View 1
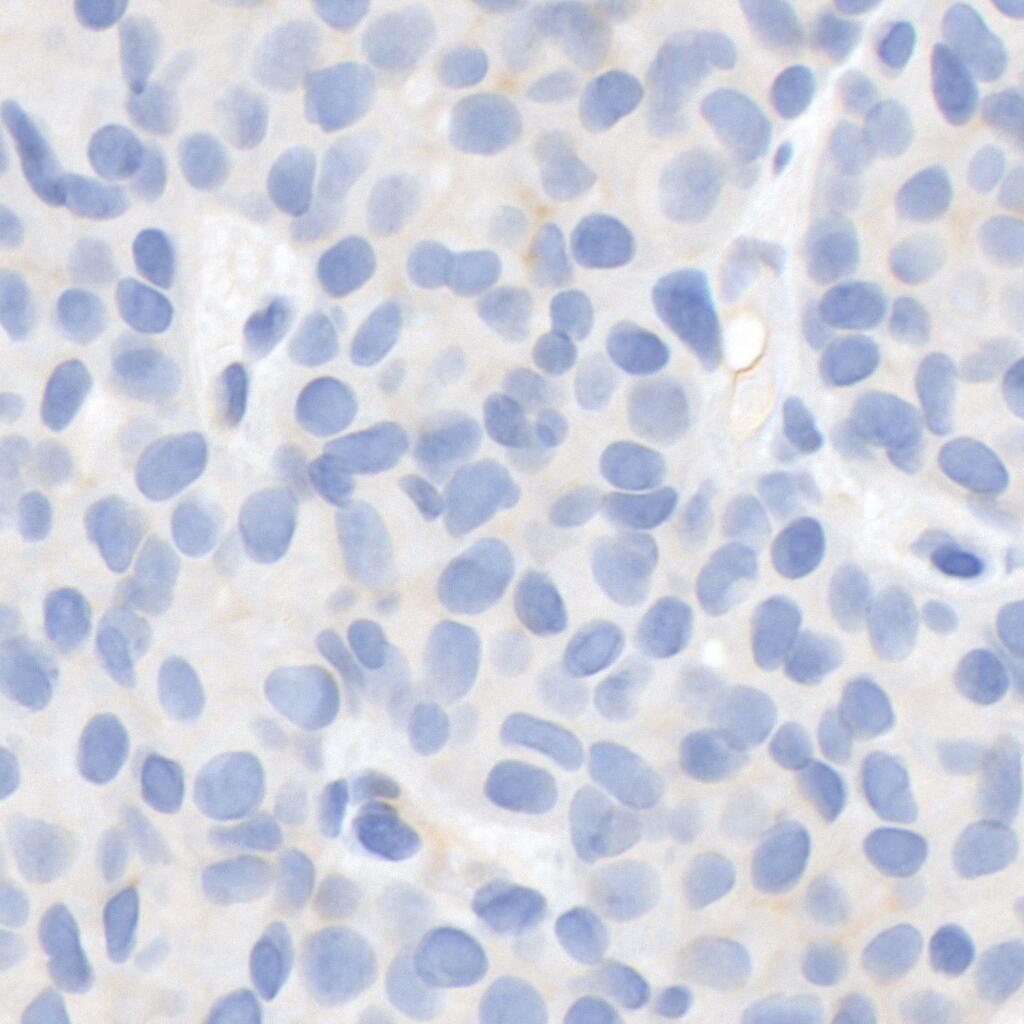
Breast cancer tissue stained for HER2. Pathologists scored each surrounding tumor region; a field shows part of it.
HER2 score of the region: 0 (negative).
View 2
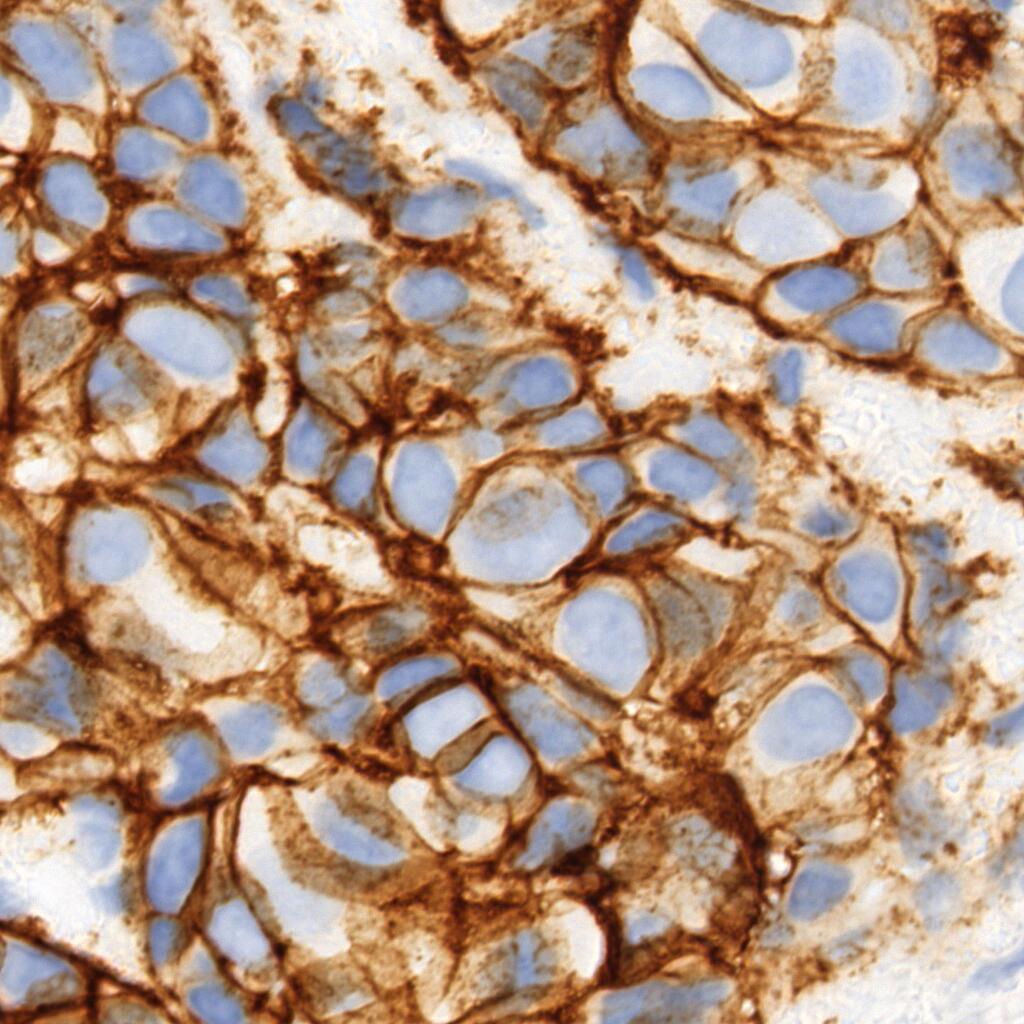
IHC score of the tumor region: 3+, positive. This score means strong, complete circumferential membrane staining in more than 10% of tumor cells.
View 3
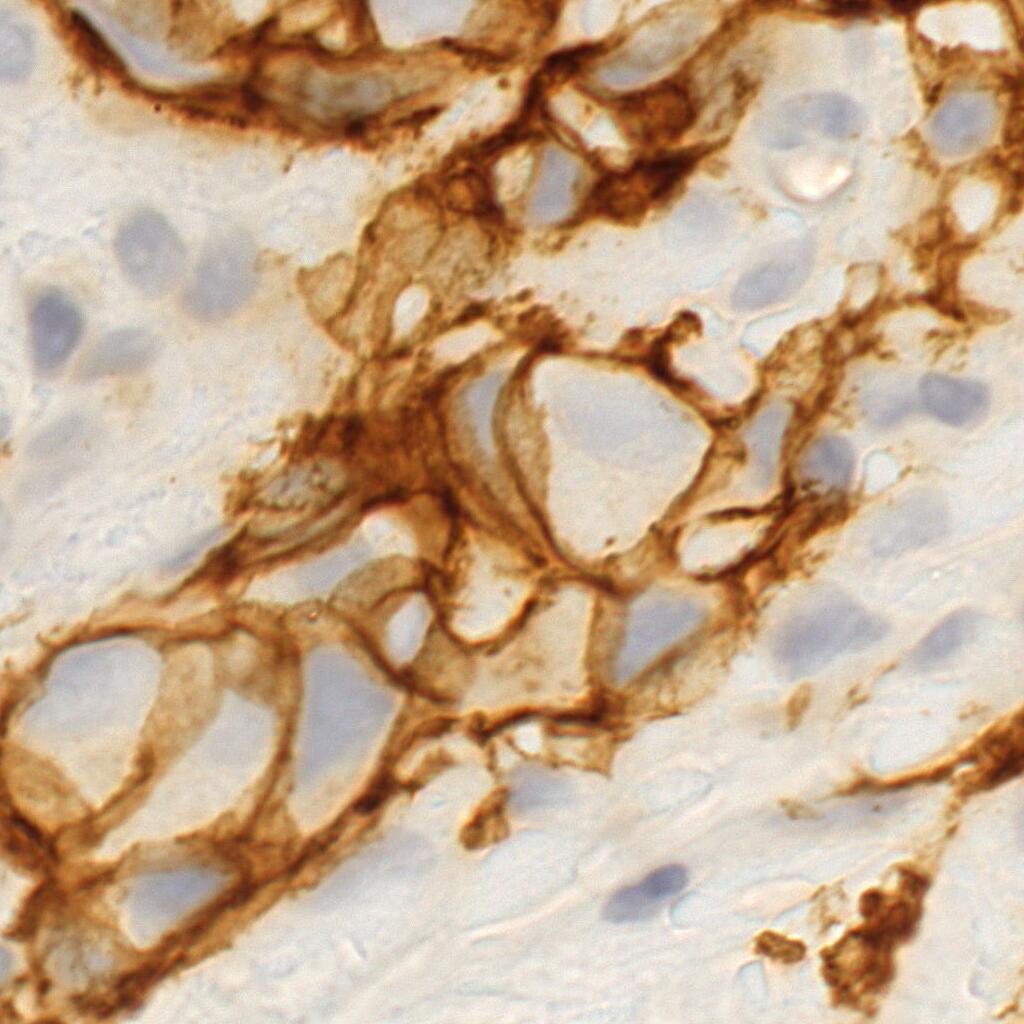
Region's HER2 IHC score: 3+ (positive).
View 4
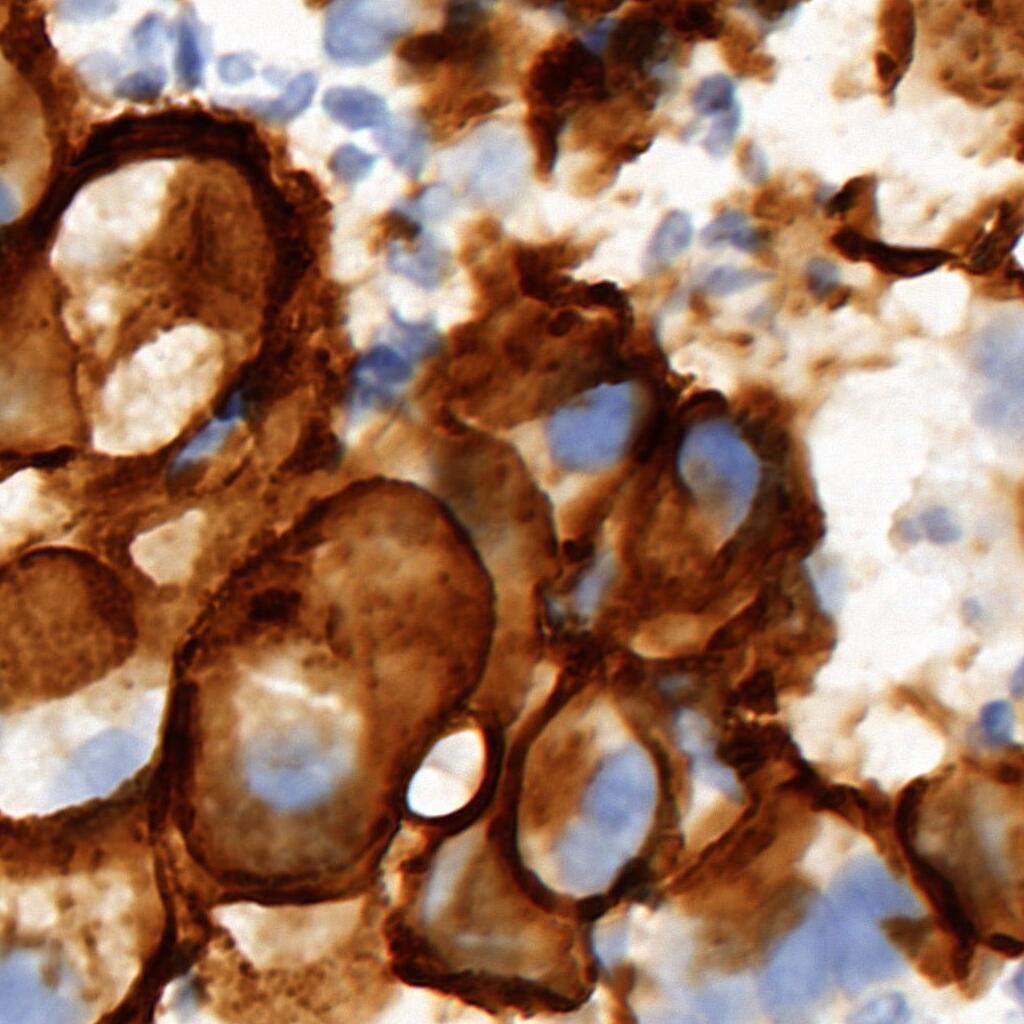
The region scores 3+, which is positive.